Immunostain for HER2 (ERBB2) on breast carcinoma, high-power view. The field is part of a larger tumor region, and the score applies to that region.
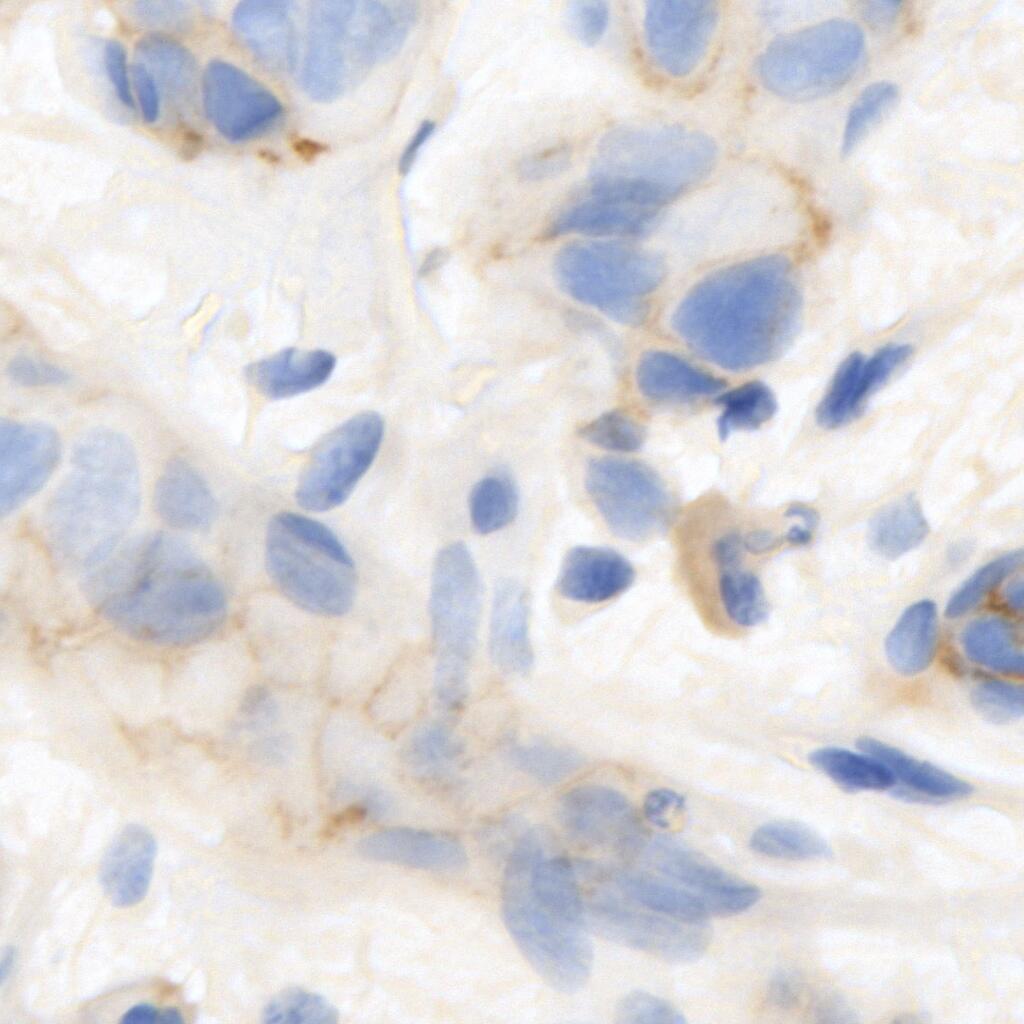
Region's HER2 IHC score: 1+
Interpretation: negative